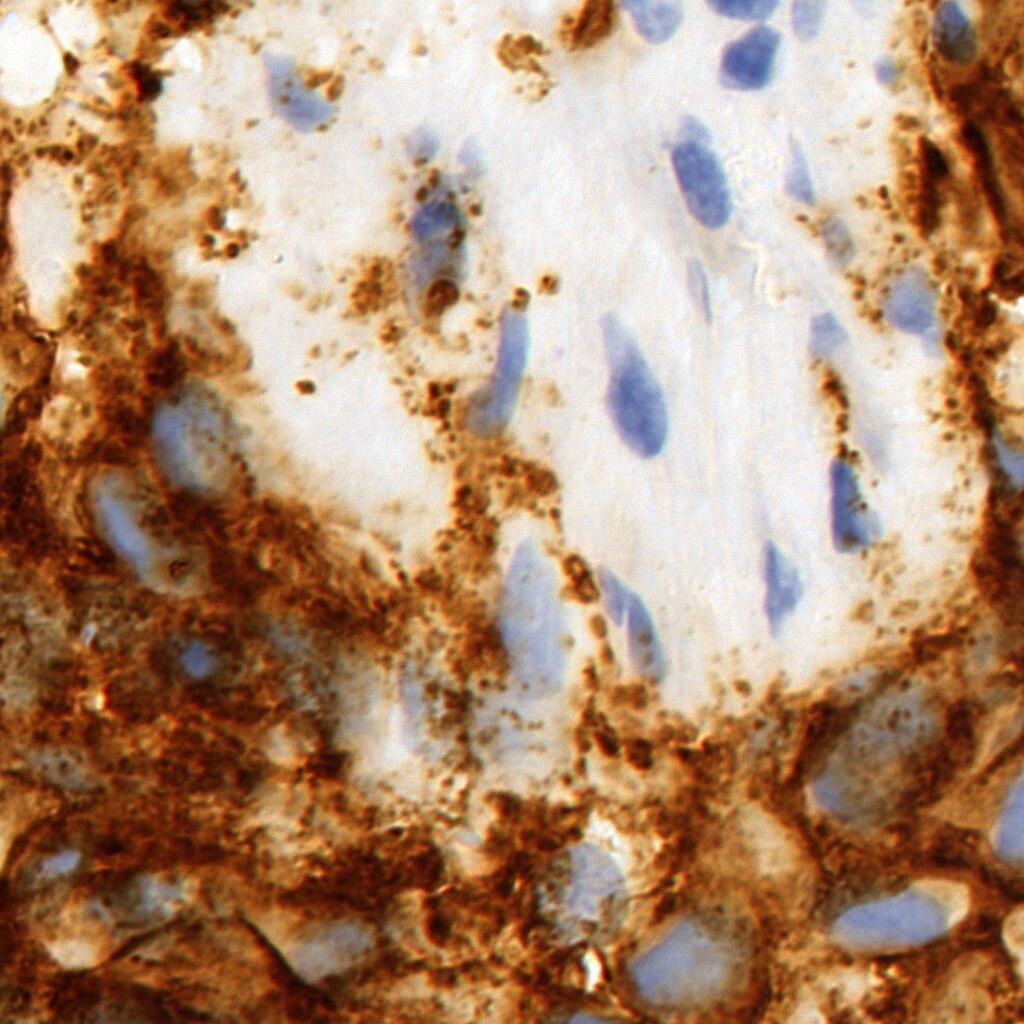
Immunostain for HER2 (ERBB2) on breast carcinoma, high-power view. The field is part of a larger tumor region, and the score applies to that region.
HER2 score of the region: 3+, positive. This score means strong, complete circumferential membrane staining in more than 10% of tumor cells. One field does not decide a patient's score, which is read over all tumor cells in the specimen.